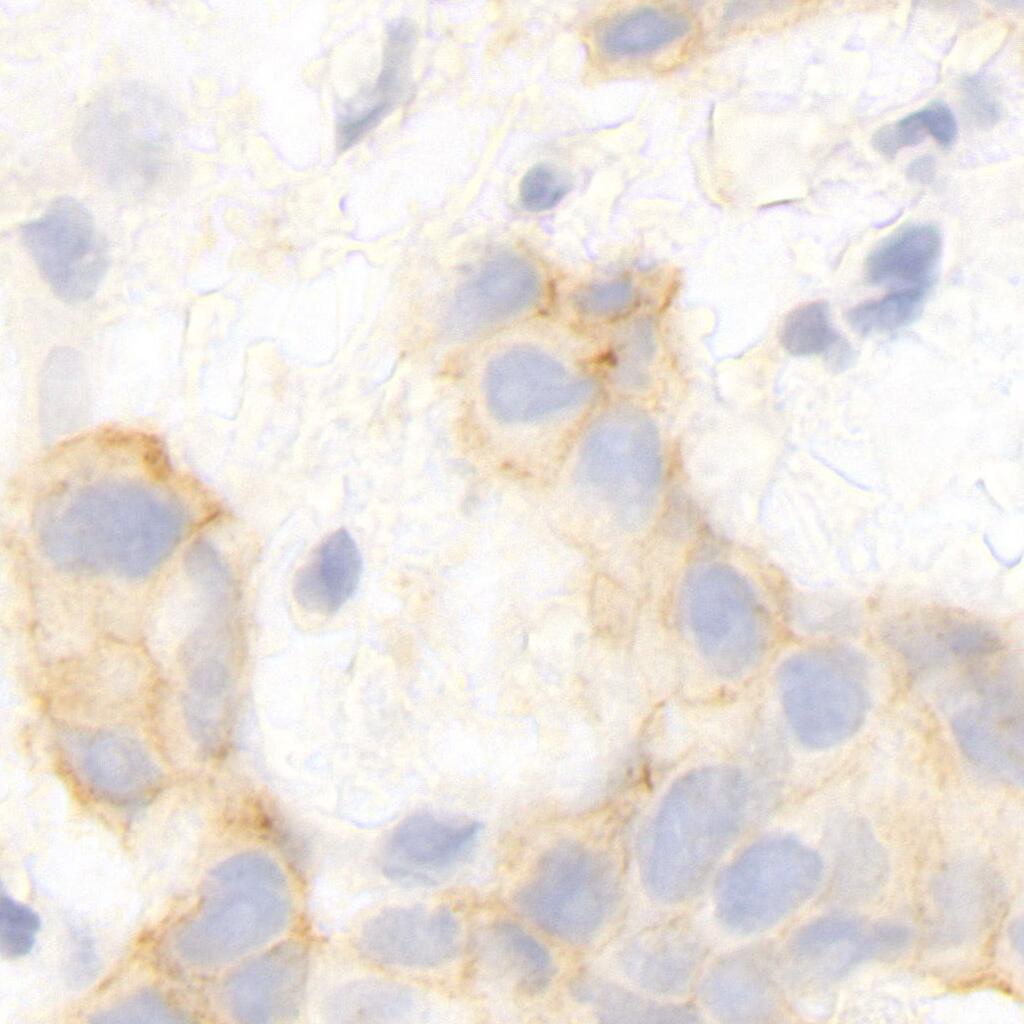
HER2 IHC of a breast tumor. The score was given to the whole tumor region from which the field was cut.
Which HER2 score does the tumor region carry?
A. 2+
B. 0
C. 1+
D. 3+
C. 1+